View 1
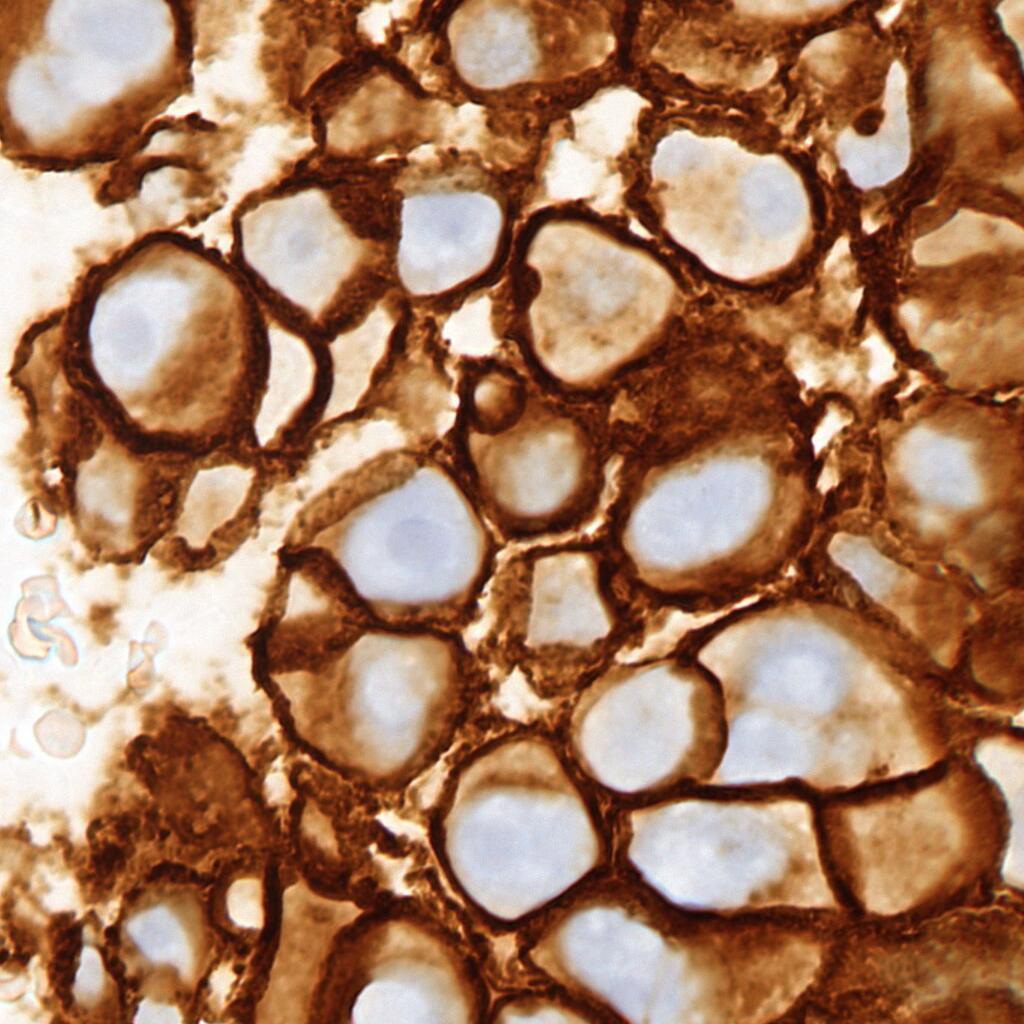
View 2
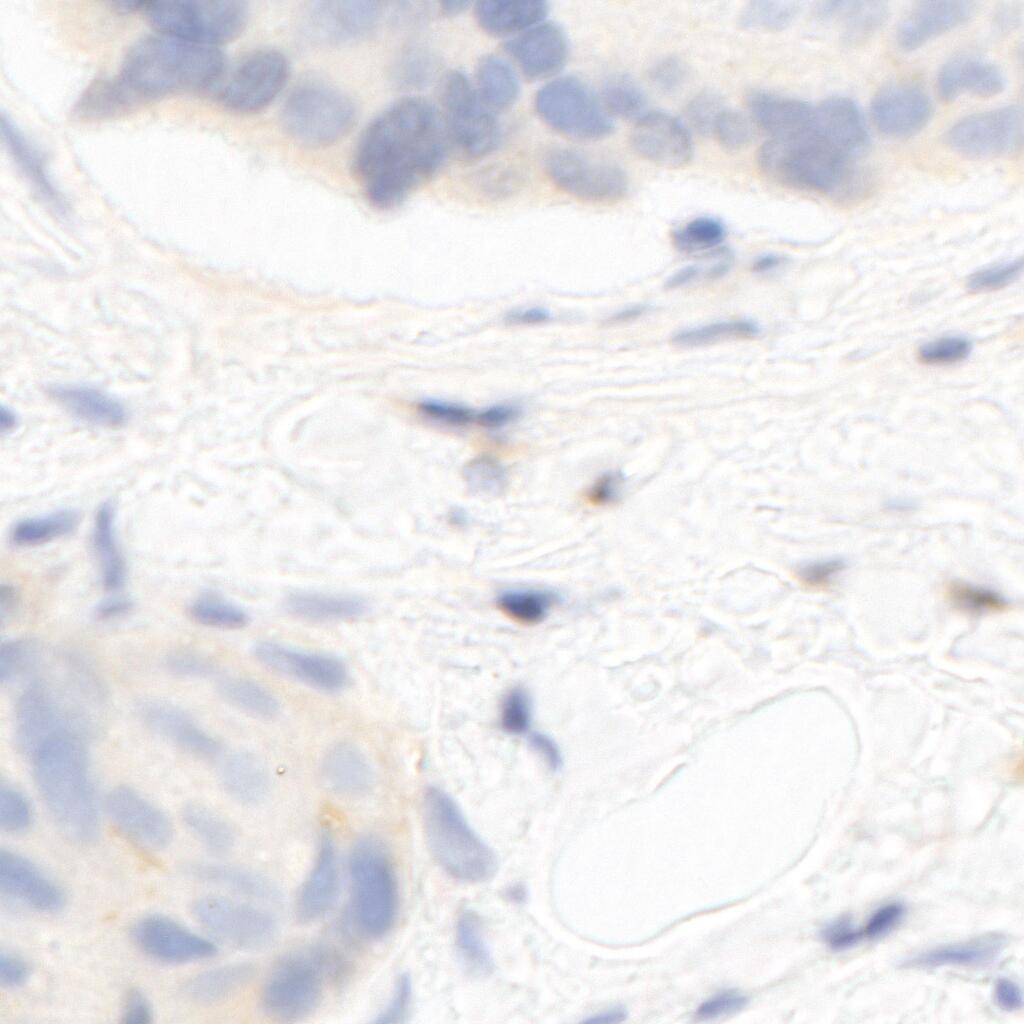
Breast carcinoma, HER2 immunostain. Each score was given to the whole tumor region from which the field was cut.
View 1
Region's HER2 IHC score: 3+ (positive).
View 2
The region is negative for HER2 by immunohistochemistry (score 0).